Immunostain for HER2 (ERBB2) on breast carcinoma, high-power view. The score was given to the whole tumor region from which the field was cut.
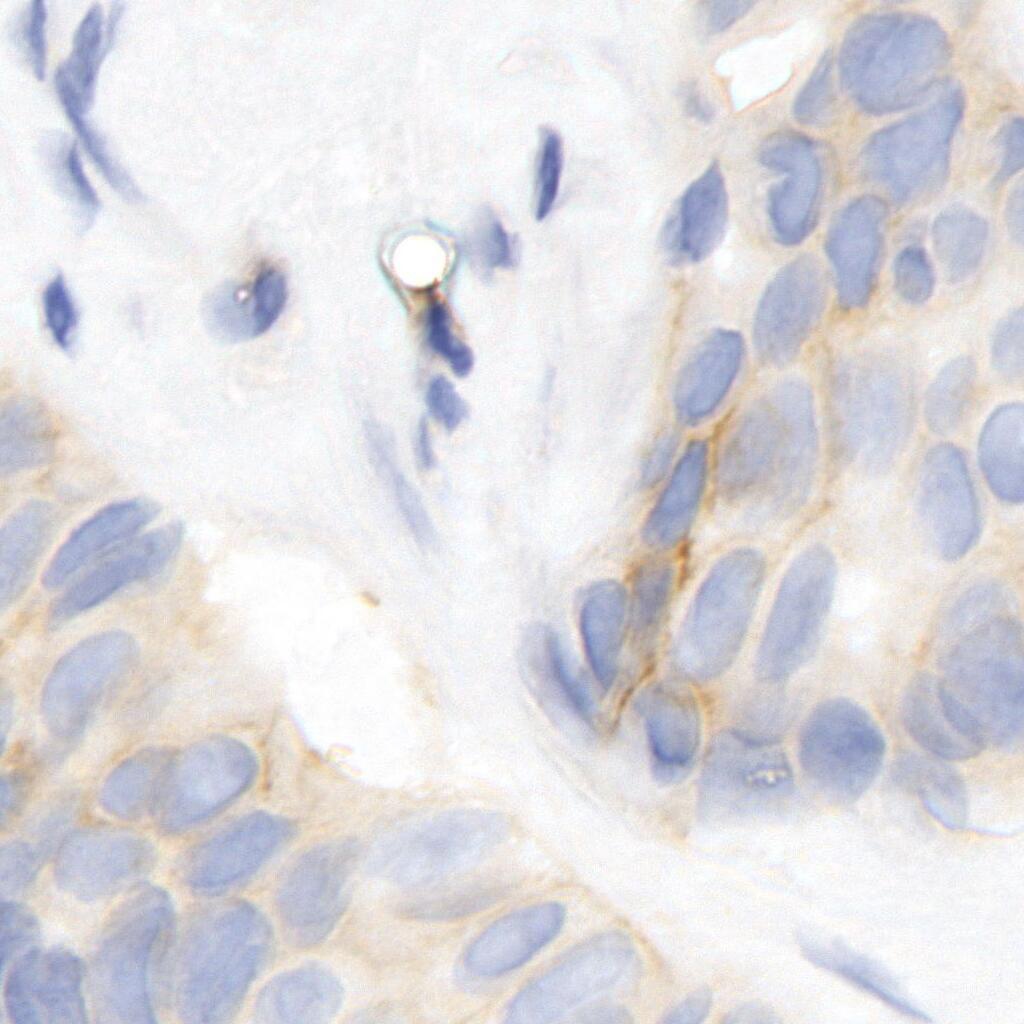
The region is negative for HER2 by immunohistochemistry (score 1+).